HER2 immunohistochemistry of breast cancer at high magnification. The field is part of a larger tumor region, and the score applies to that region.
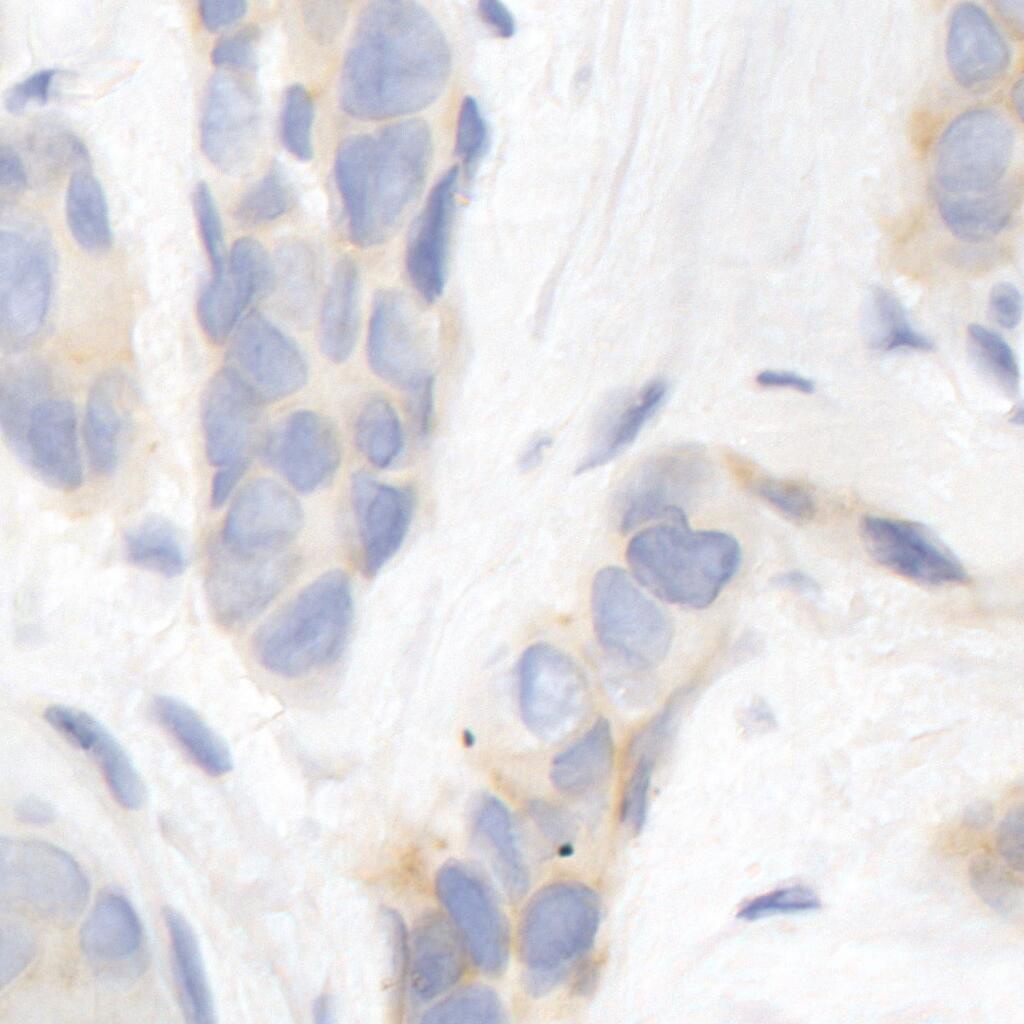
{"region_her2_score": "1+", "interpretation": "negative"}